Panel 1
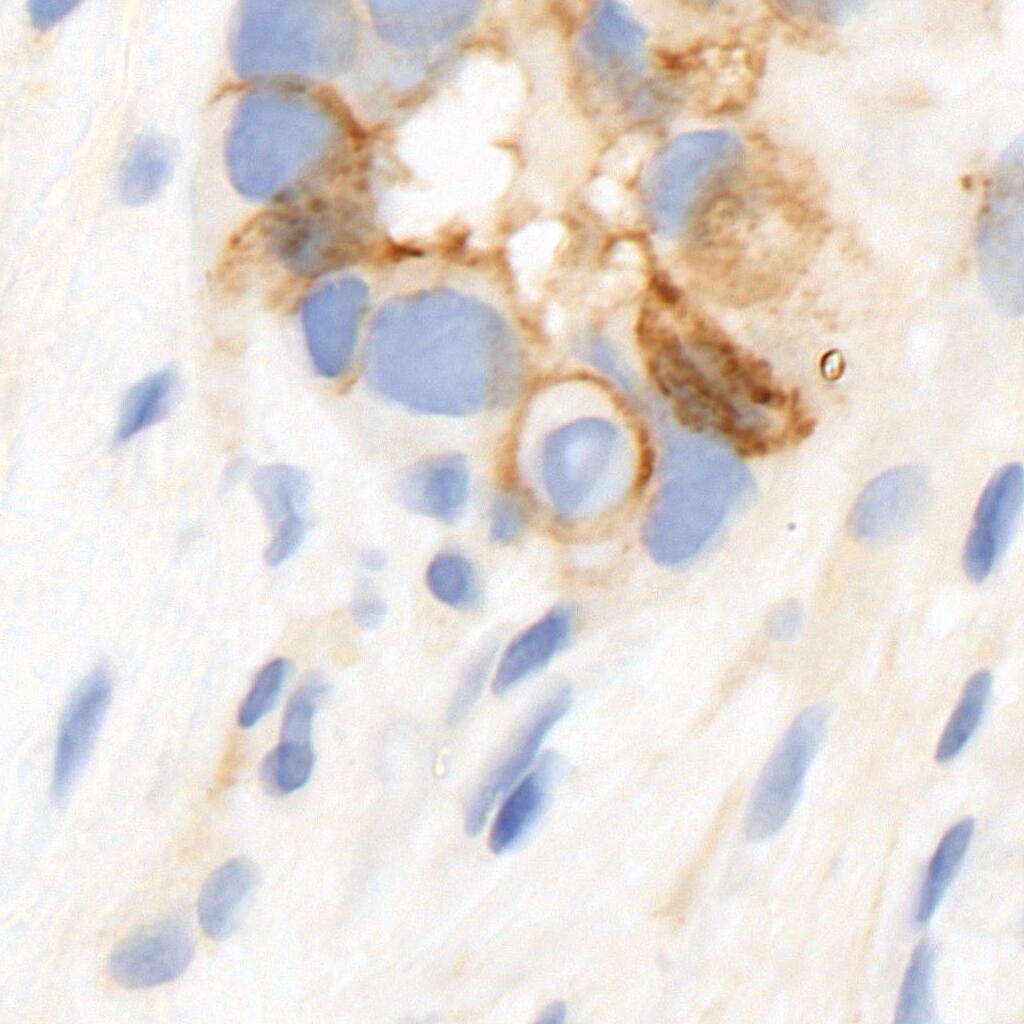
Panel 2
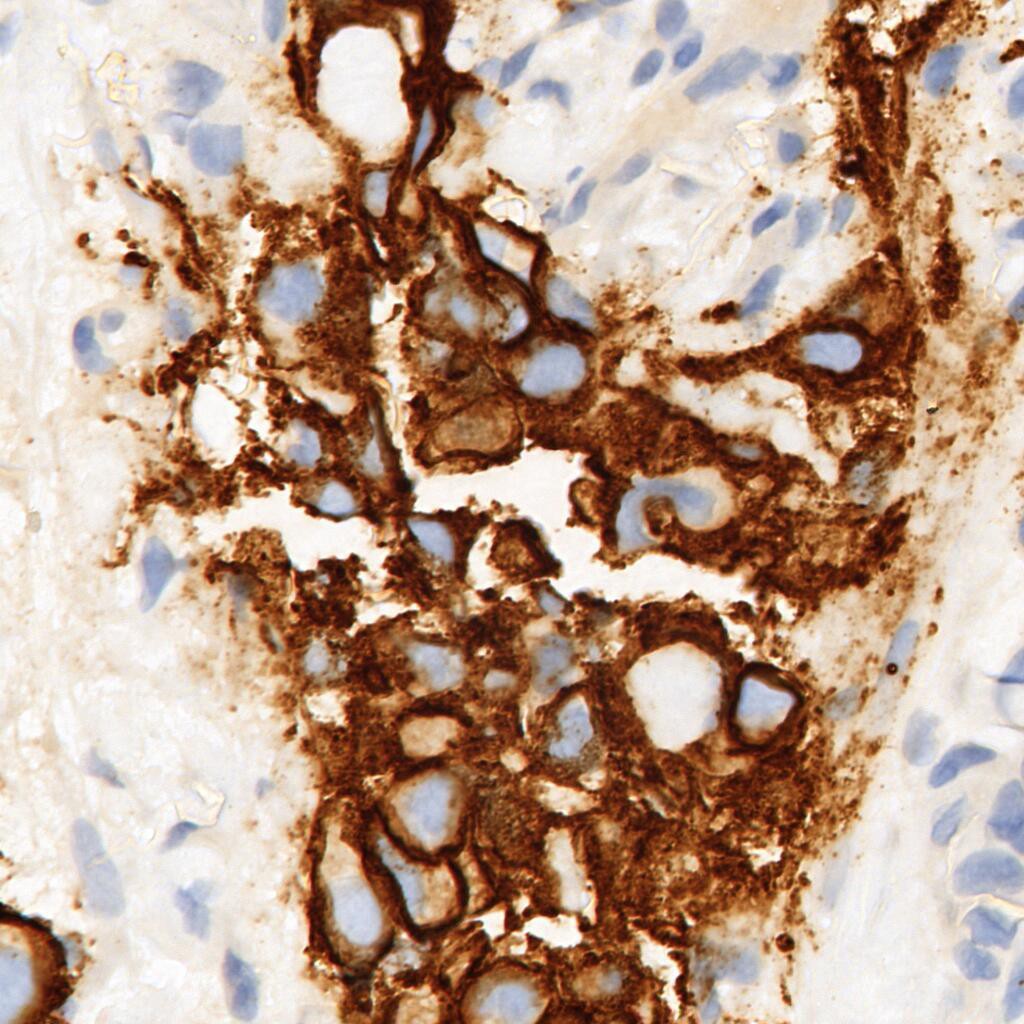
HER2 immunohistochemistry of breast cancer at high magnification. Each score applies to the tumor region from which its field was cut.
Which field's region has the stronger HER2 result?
The region of Panel 2 (3+) scores higher than the region of Panel 1 (1+).
Panel 1: negative.
Panel 2: positive.